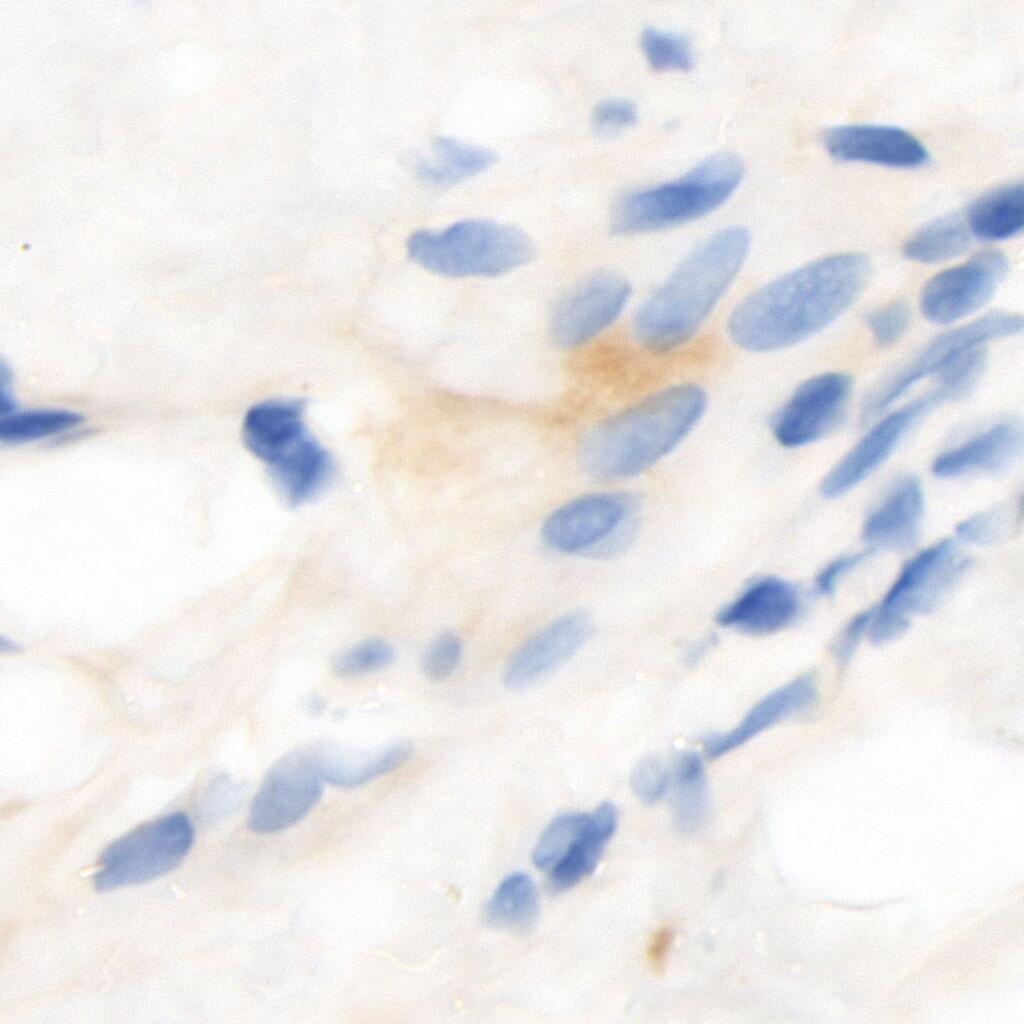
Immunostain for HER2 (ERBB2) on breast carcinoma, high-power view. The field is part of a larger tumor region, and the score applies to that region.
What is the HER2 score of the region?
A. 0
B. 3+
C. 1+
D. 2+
A. 0